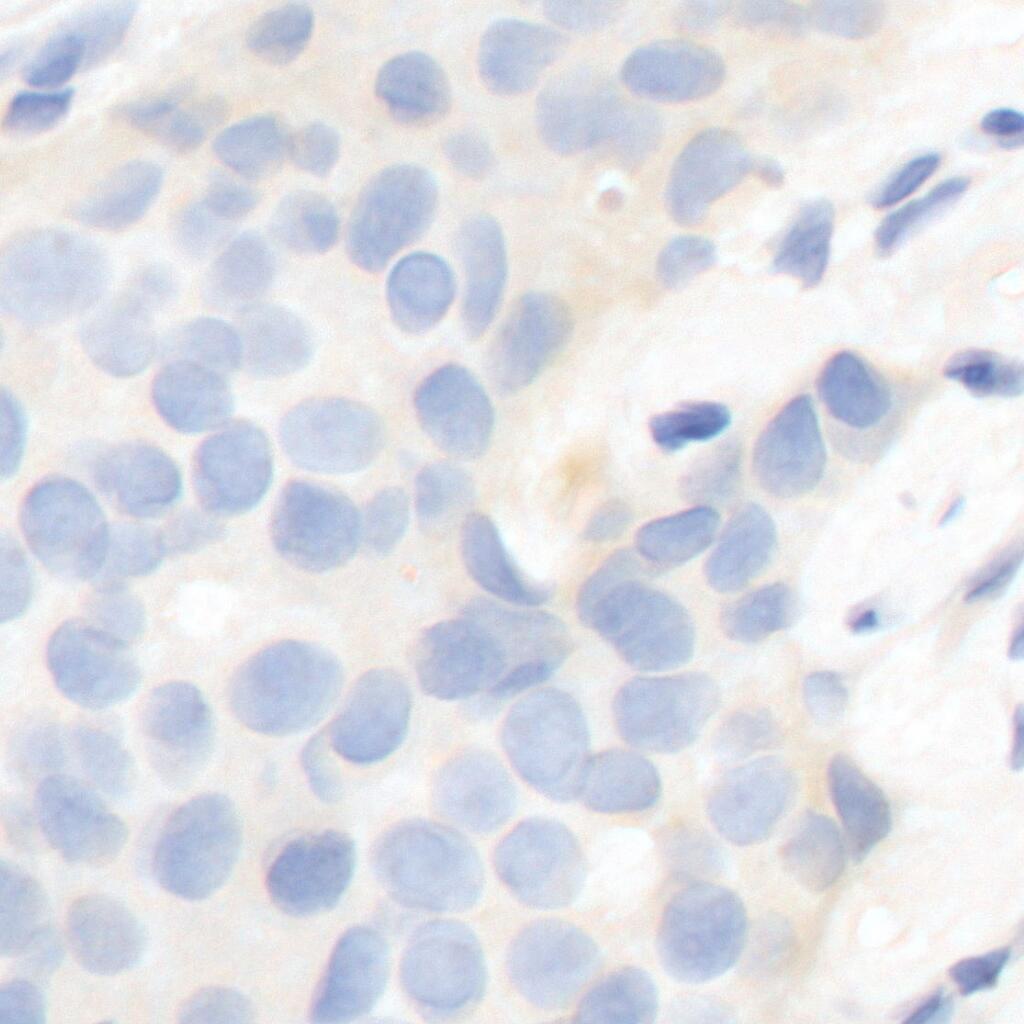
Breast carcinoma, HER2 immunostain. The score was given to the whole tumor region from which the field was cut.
Region's HER2 IHC score: 0
Interpretation: negative